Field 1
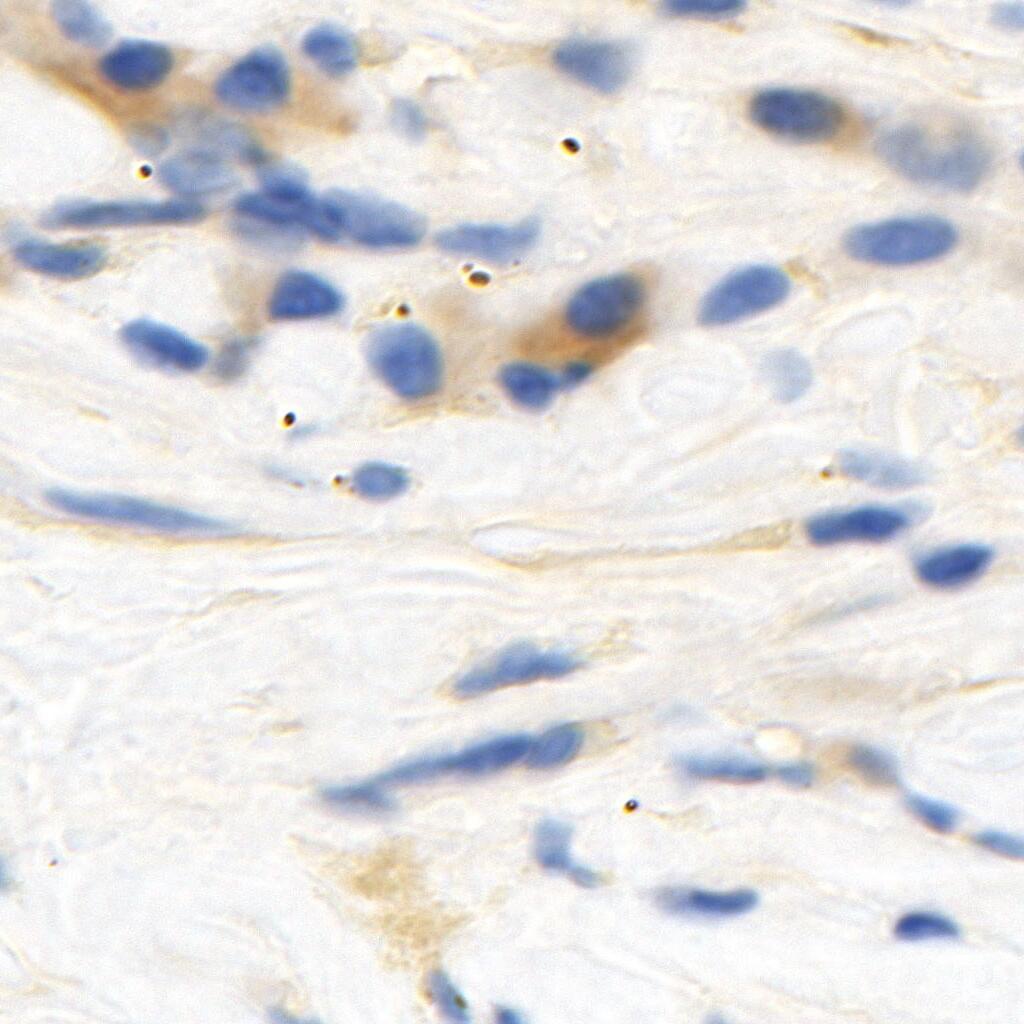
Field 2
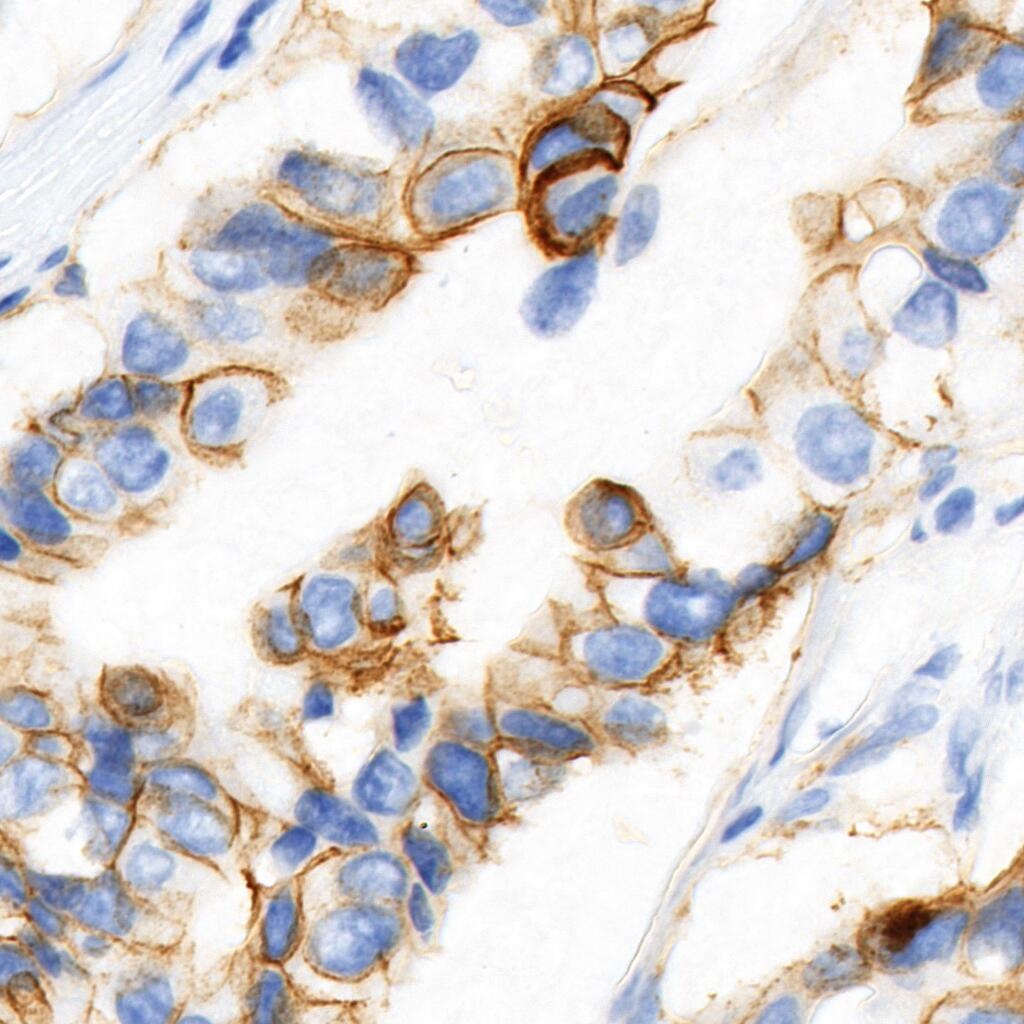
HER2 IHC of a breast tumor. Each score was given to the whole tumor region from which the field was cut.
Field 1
{"region_her2_ihc_score": "0", "interpretation": "negative"}
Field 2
{"region_her2_ihc_score": "2+", "interpretation": "equivocal"}